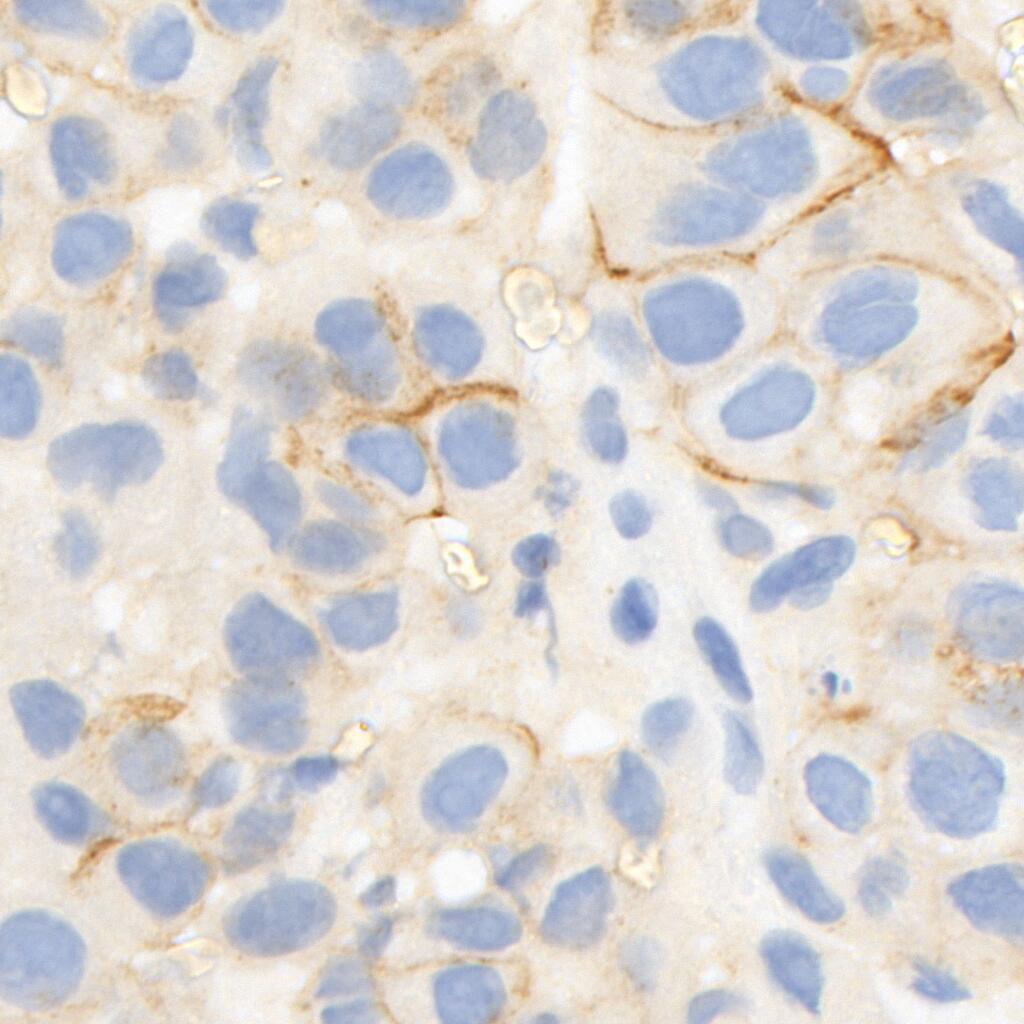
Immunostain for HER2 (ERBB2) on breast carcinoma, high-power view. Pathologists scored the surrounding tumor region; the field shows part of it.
{"region_her2_score": "1+", "interpretation": "negative"}